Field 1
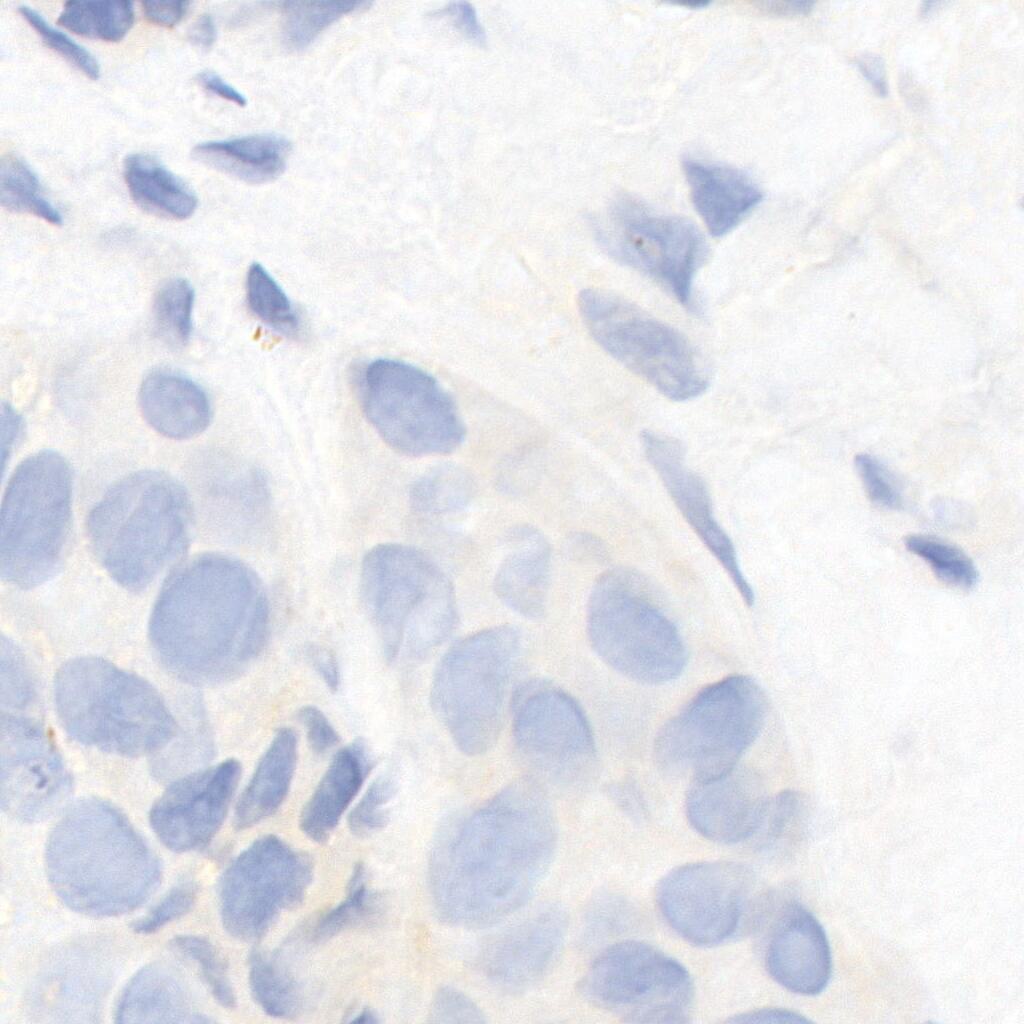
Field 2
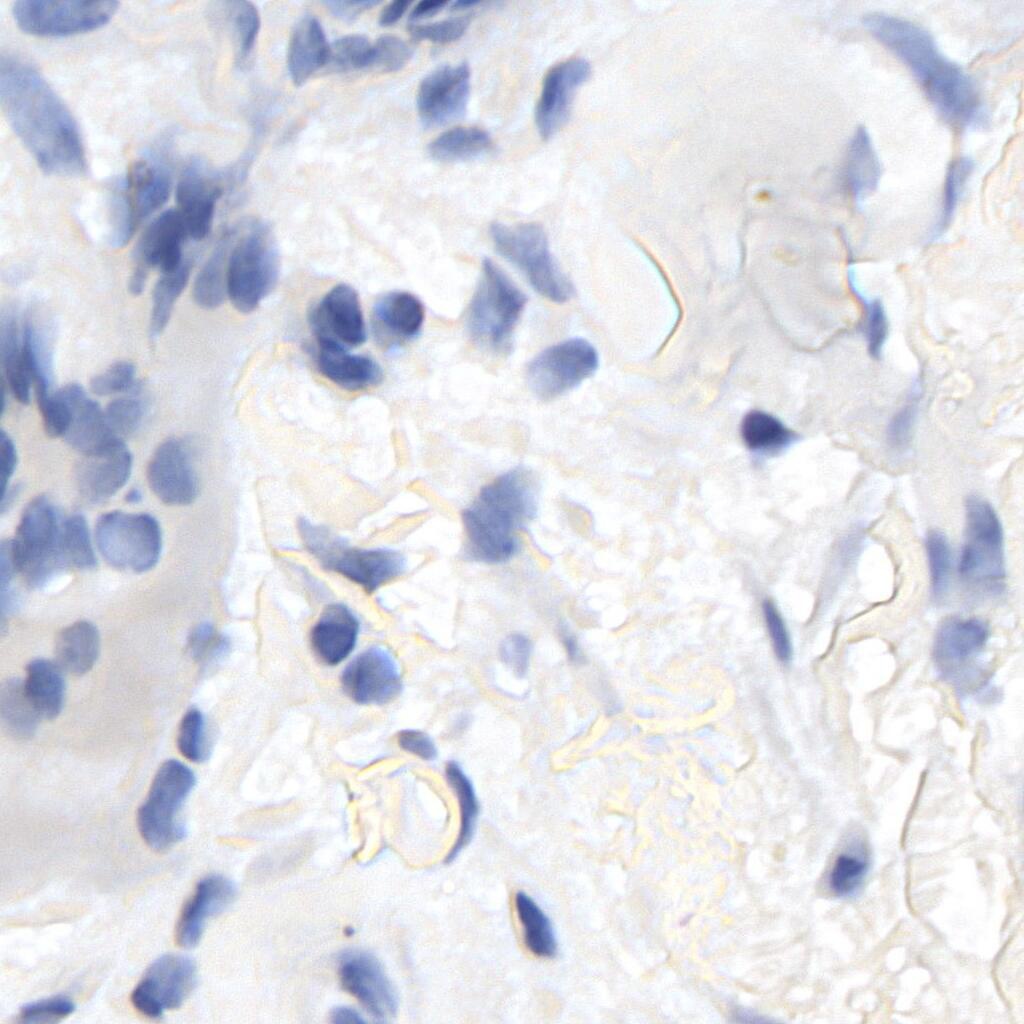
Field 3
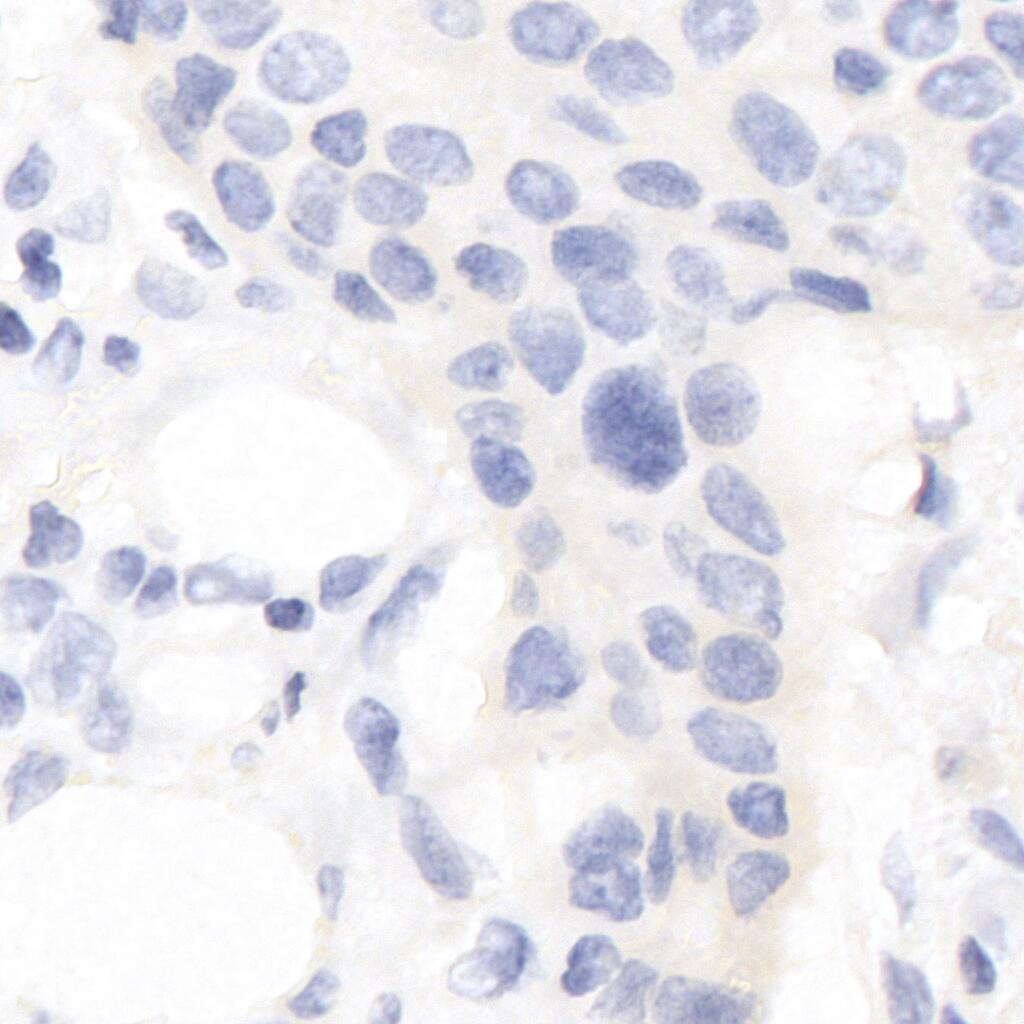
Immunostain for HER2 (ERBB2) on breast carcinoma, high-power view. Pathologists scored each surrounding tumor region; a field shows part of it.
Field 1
The region scores 0, which is negative.
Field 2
IHC score of the tumor region: 0 (negative).
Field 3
The region scores 0, which is negative.